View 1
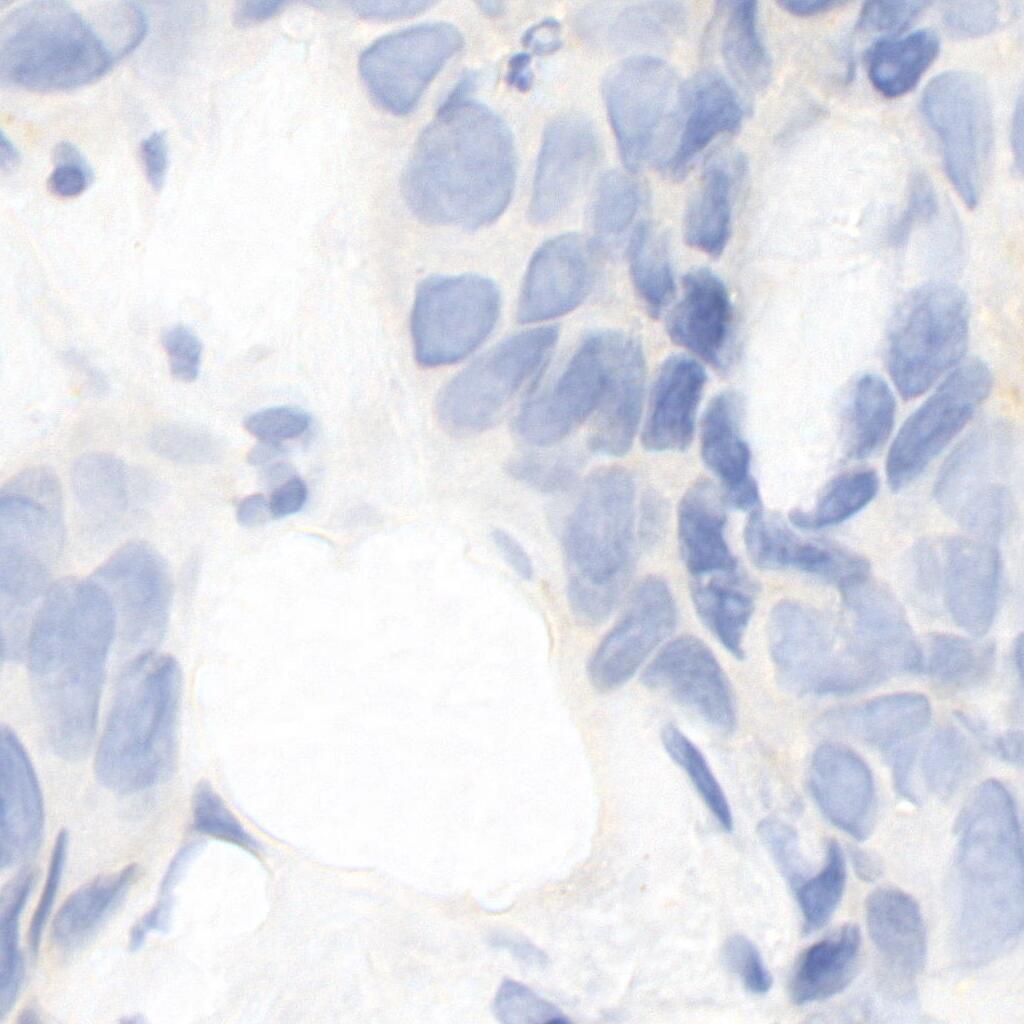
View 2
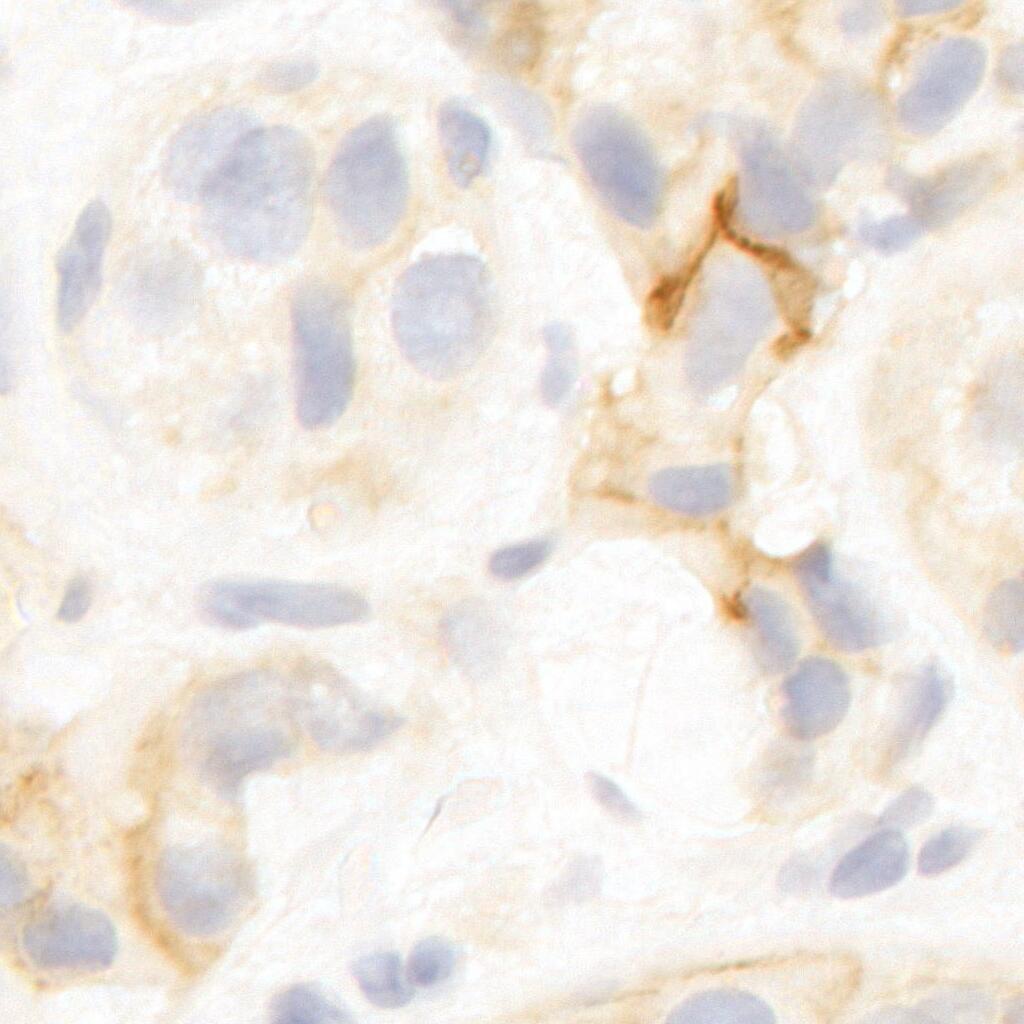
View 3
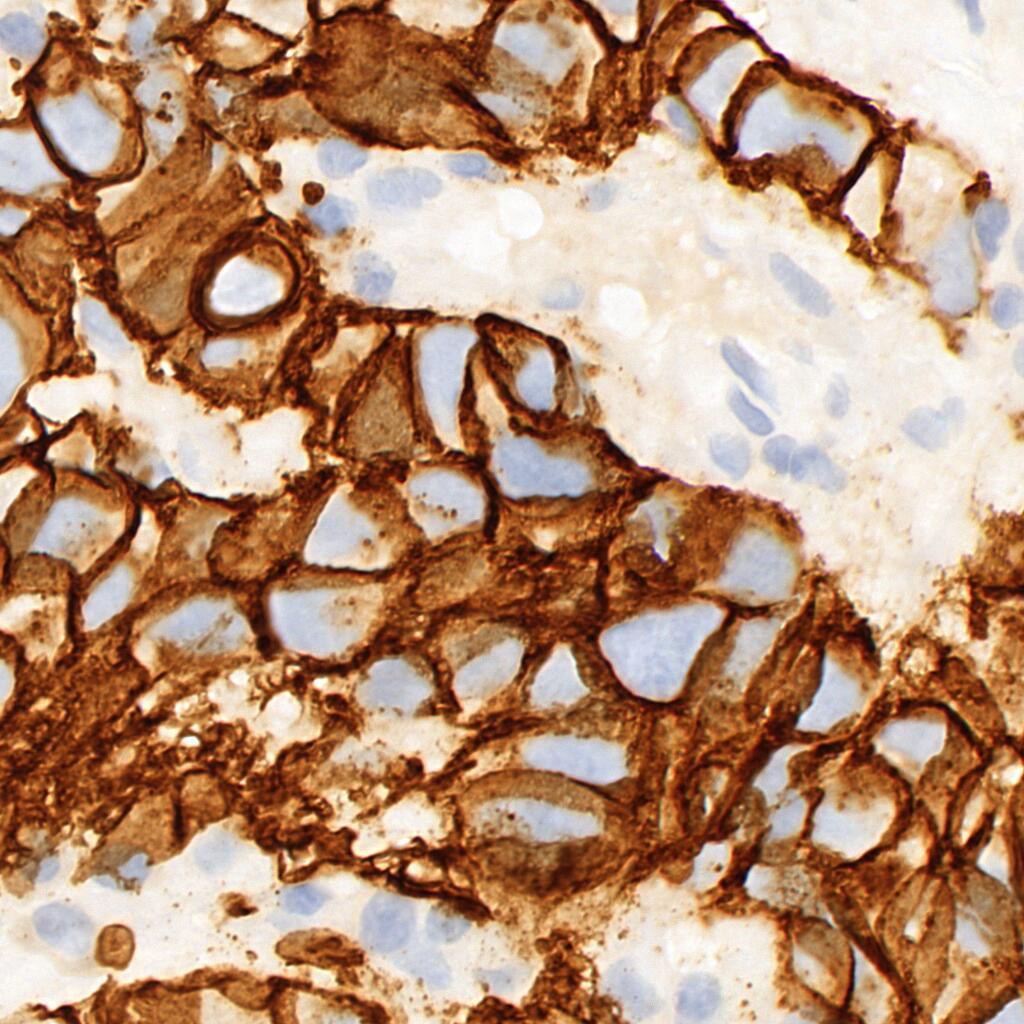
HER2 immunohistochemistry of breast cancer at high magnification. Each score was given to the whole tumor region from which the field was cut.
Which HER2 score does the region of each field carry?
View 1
The region is negative for HER2 by immunohistochemistry (score 0). A patient's HER2 score is read over the whole tumor, not one field.
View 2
The region scores 1+, a score defined as faint or weak, incomplete membrane staining. The result is negative.
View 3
The region scores 3+, a score defined as strong, complete circumferential membrane staining in more than 10% of tumor cells. The result is positive.